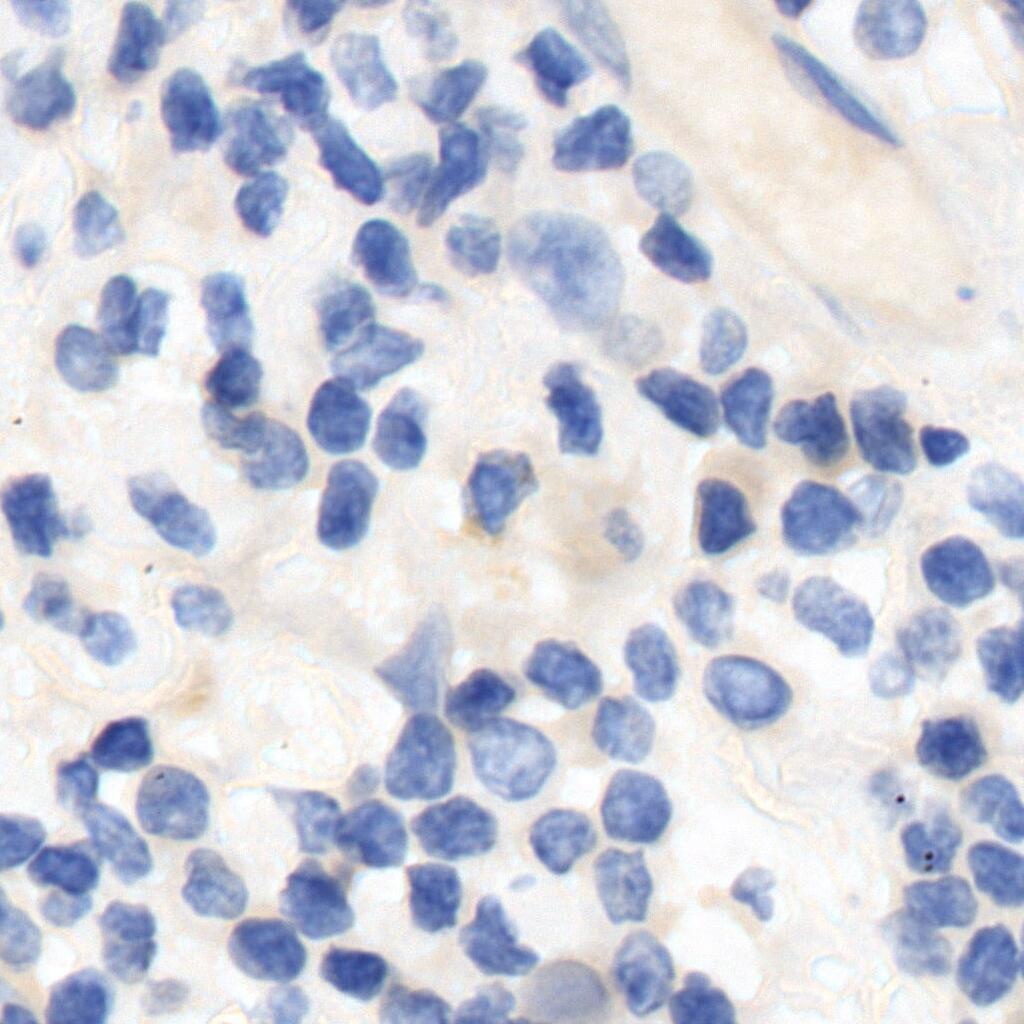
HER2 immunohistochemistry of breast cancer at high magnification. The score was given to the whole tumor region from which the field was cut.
The region is negative for HER2 by immunohistochemistry (score 0).